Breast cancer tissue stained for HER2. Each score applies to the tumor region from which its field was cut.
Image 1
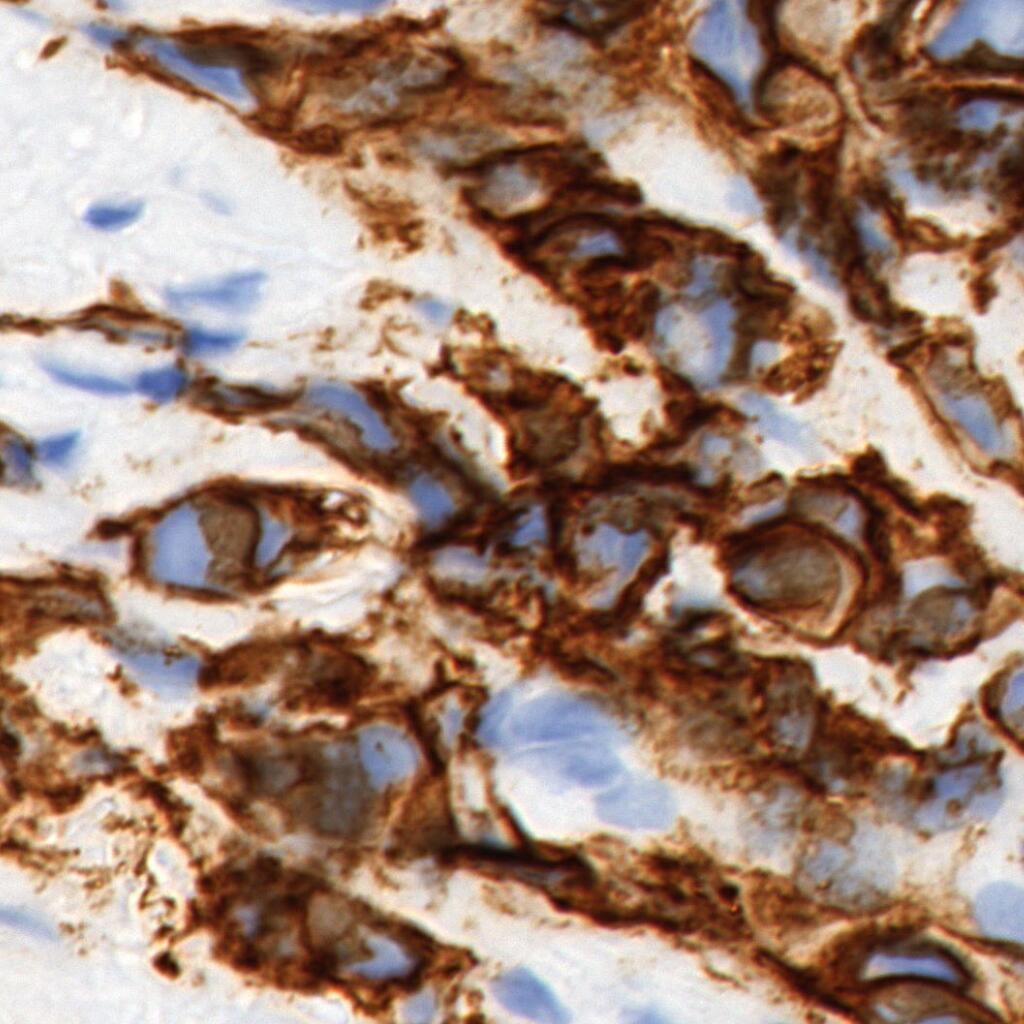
Region's HER2 IHC score: 3+
Interpretation: positive
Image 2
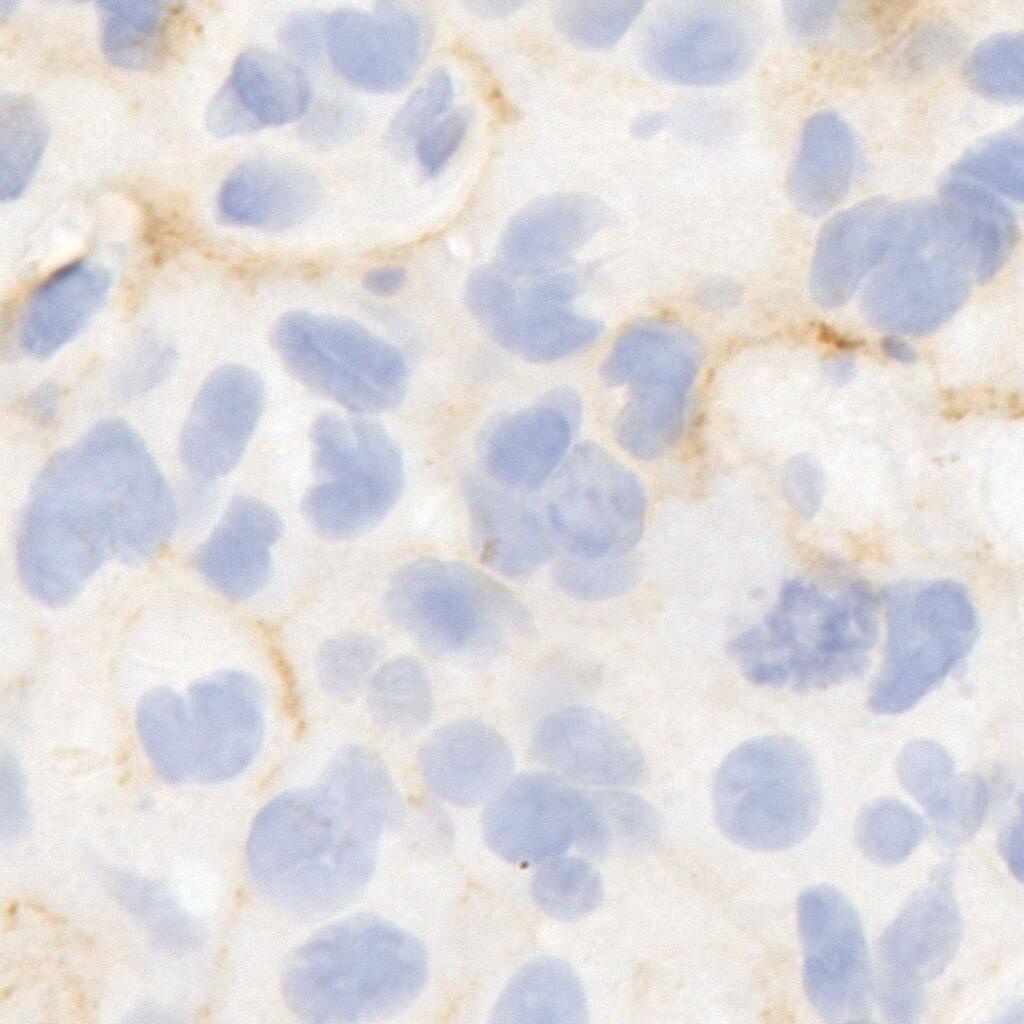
IHC score of the tumor region: 1+
Interpretation: negative
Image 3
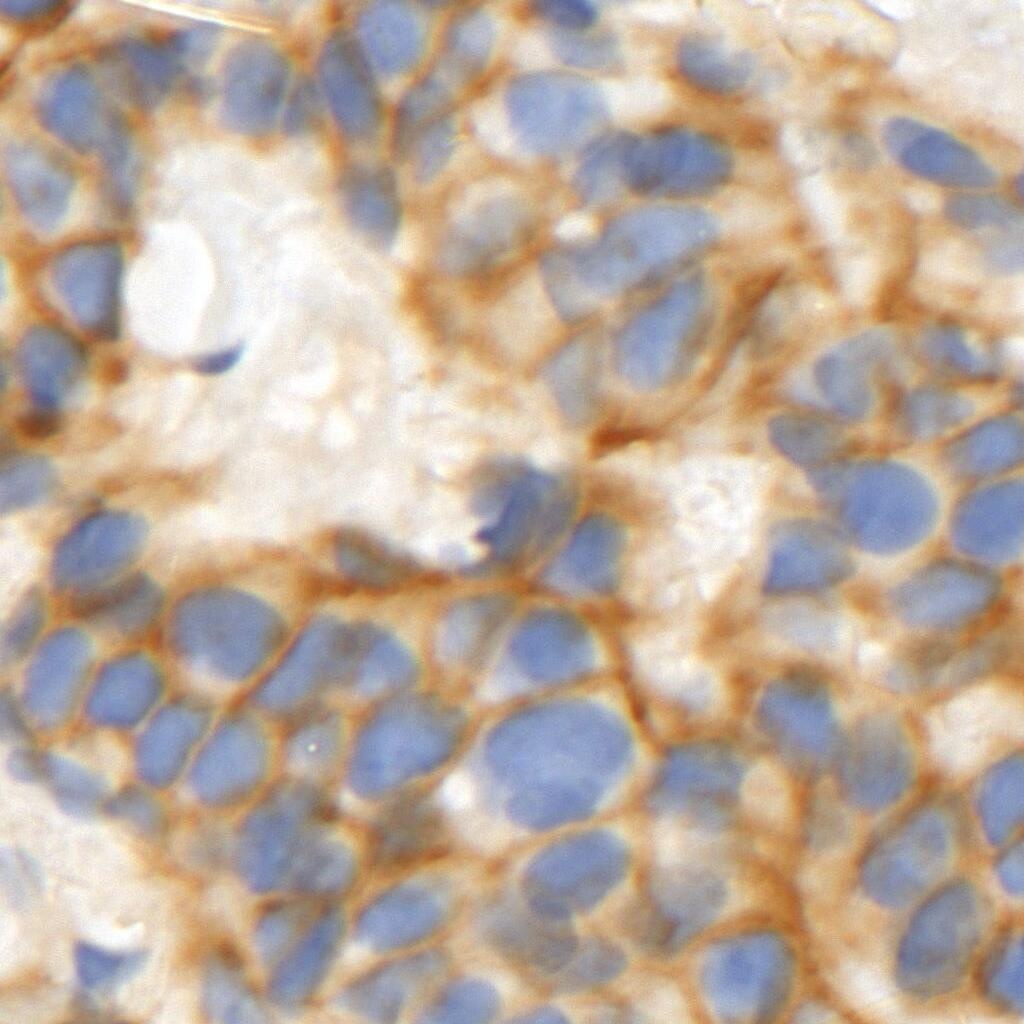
HER2 score of the region: 2+
Interpretation: equivocal